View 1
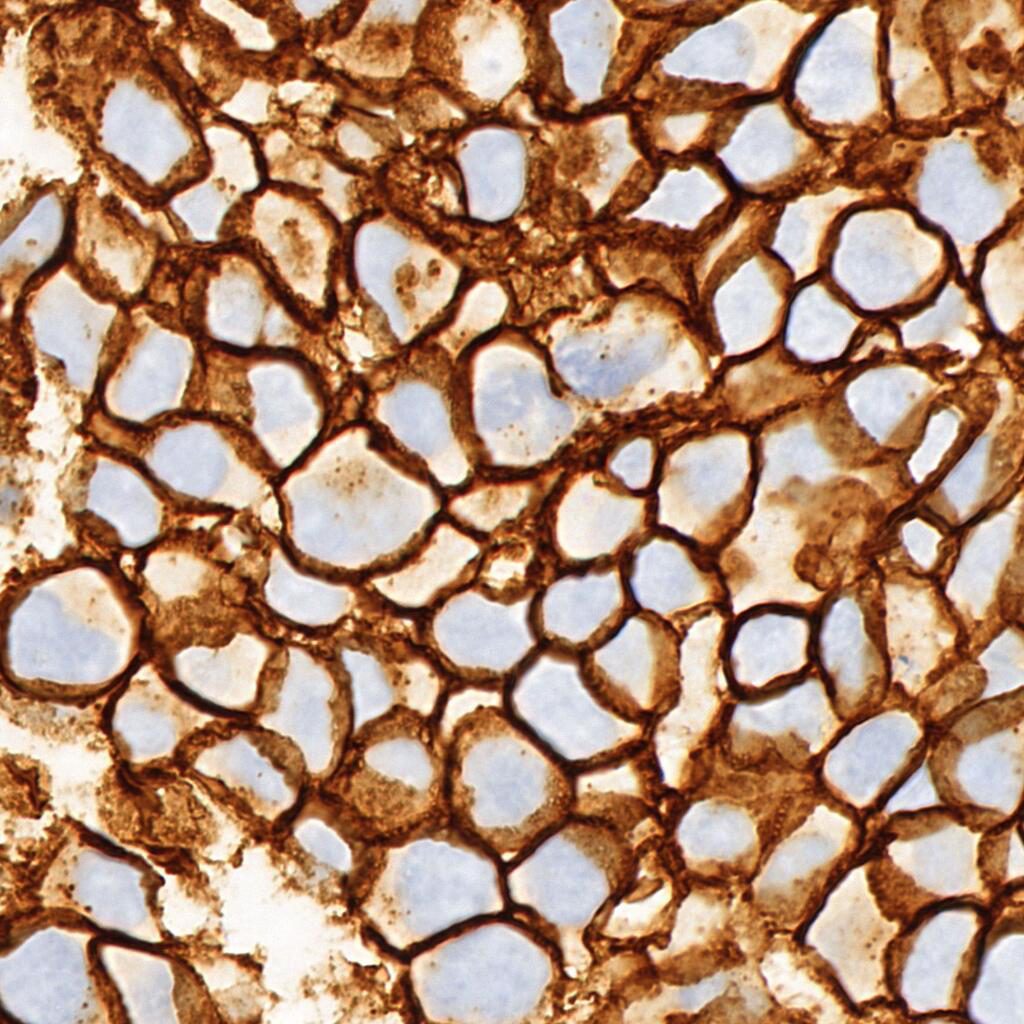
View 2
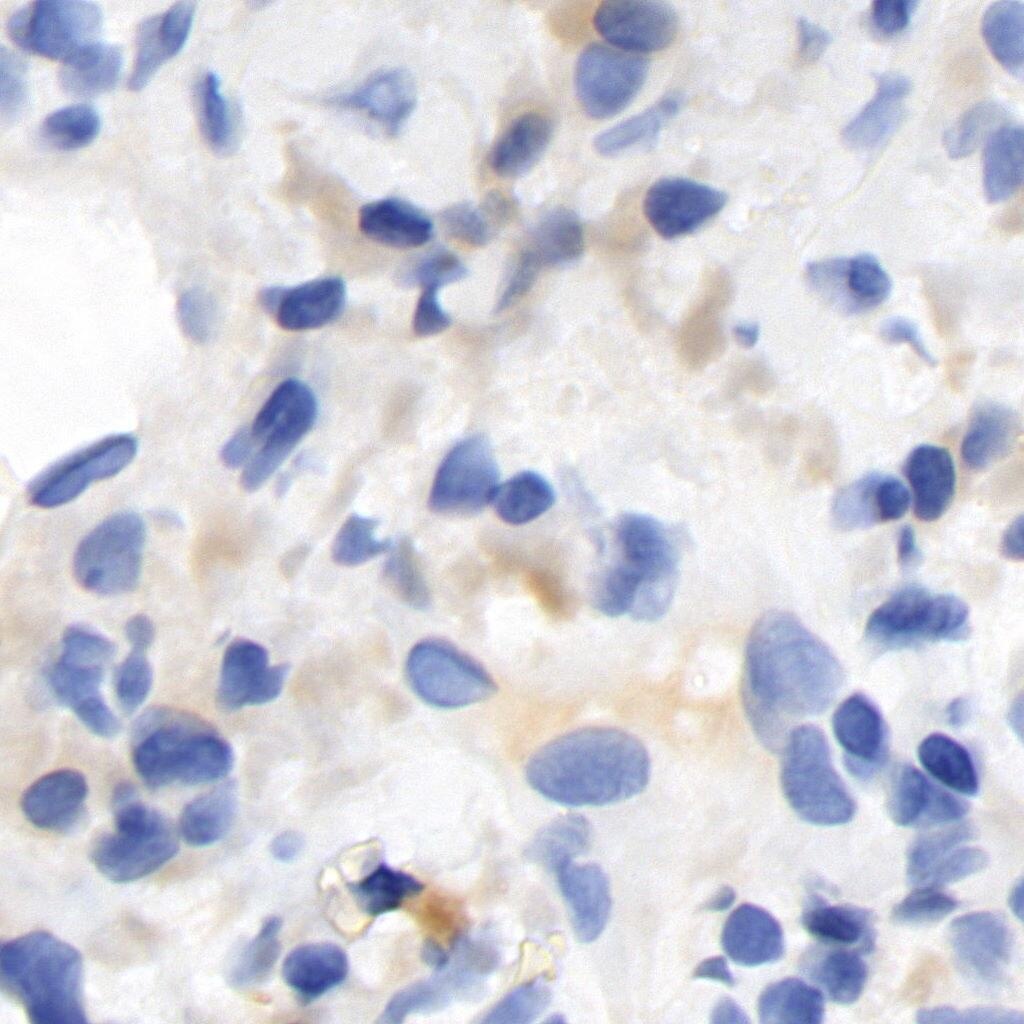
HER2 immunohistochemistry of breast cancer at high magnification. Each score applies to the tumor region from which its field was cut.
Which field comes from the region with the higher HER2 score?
The region of View 1 (3+) scores higher than the region of View 2 (0).
View 1: positive.
View 2: negative.